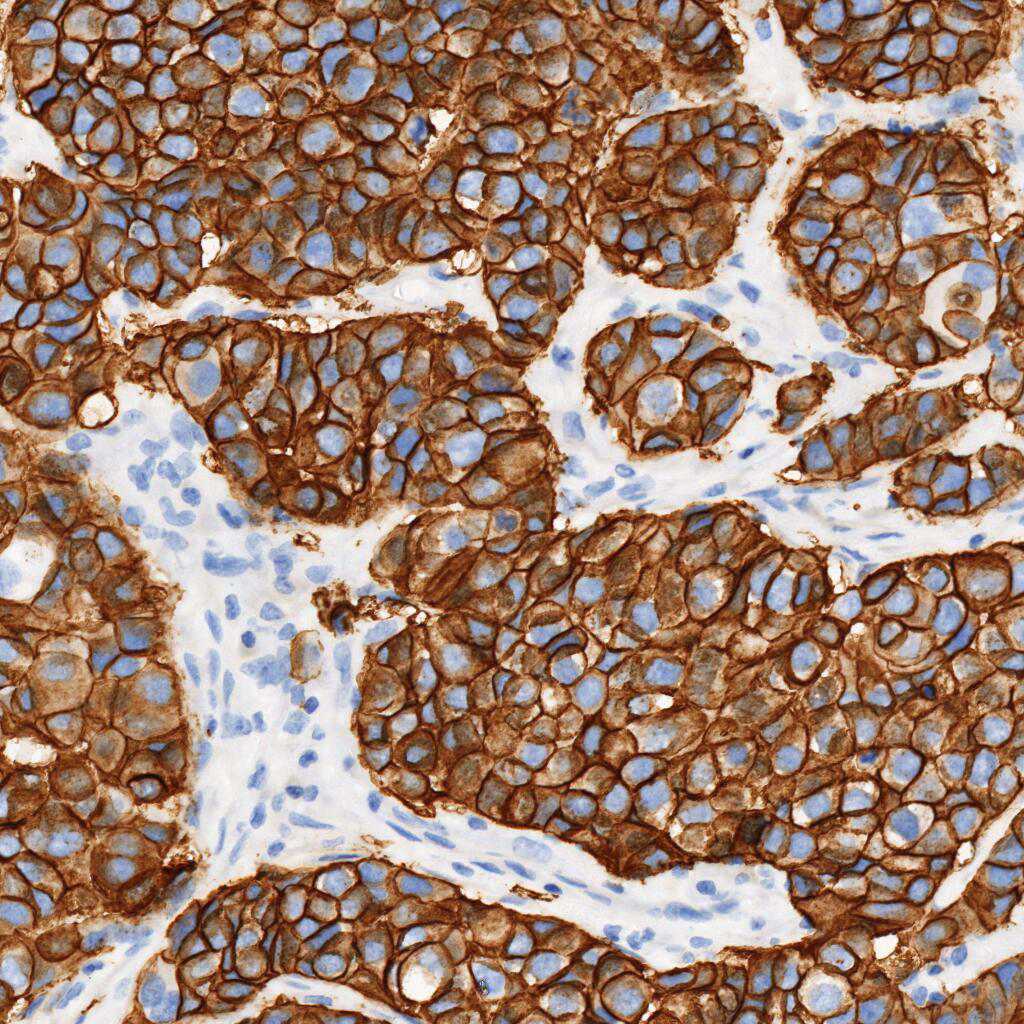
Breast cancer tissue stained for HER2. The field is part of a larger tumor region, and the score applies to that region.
IHC score of the tumor region: 3+
Interpretation: positive